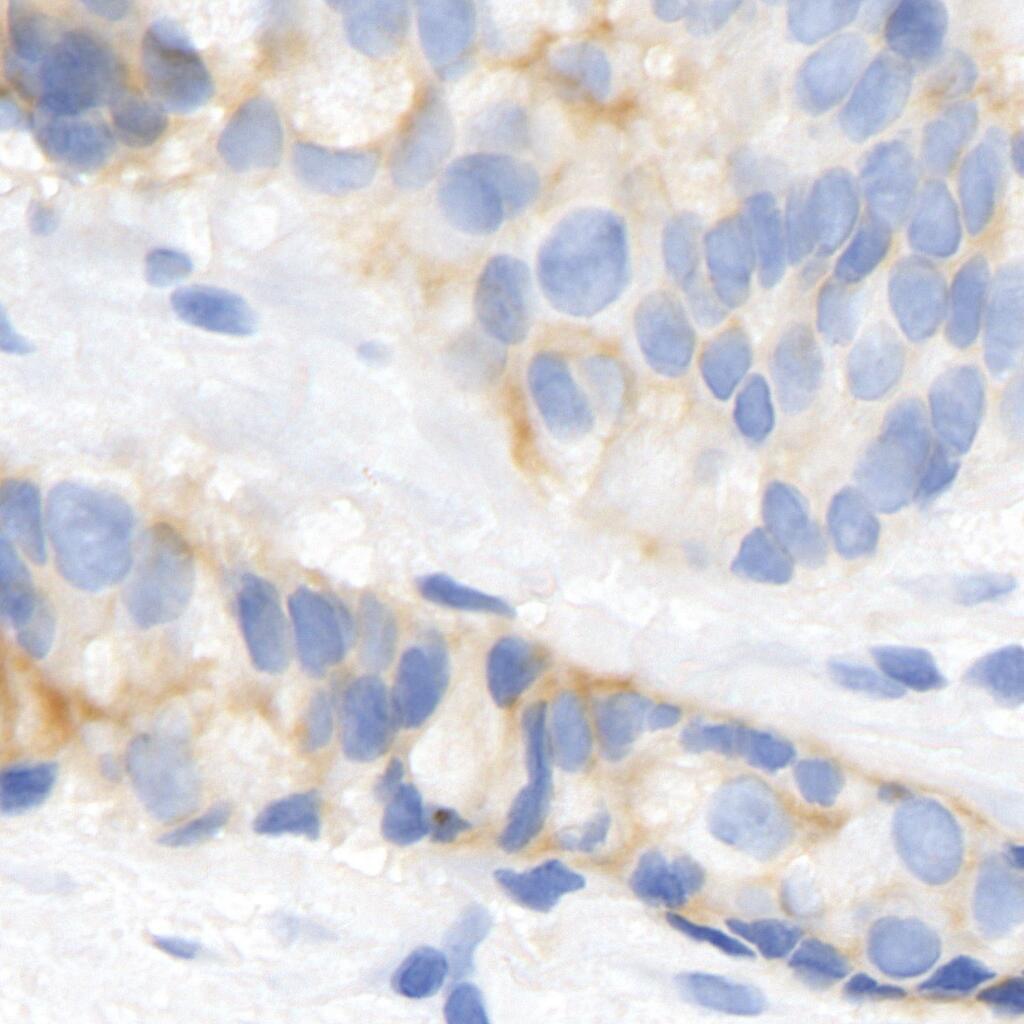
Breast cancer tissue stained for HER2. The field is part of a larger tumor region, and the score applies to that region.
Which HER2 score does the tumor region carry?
The region is negative for HER2 by immunohistochemistry (score 1+).